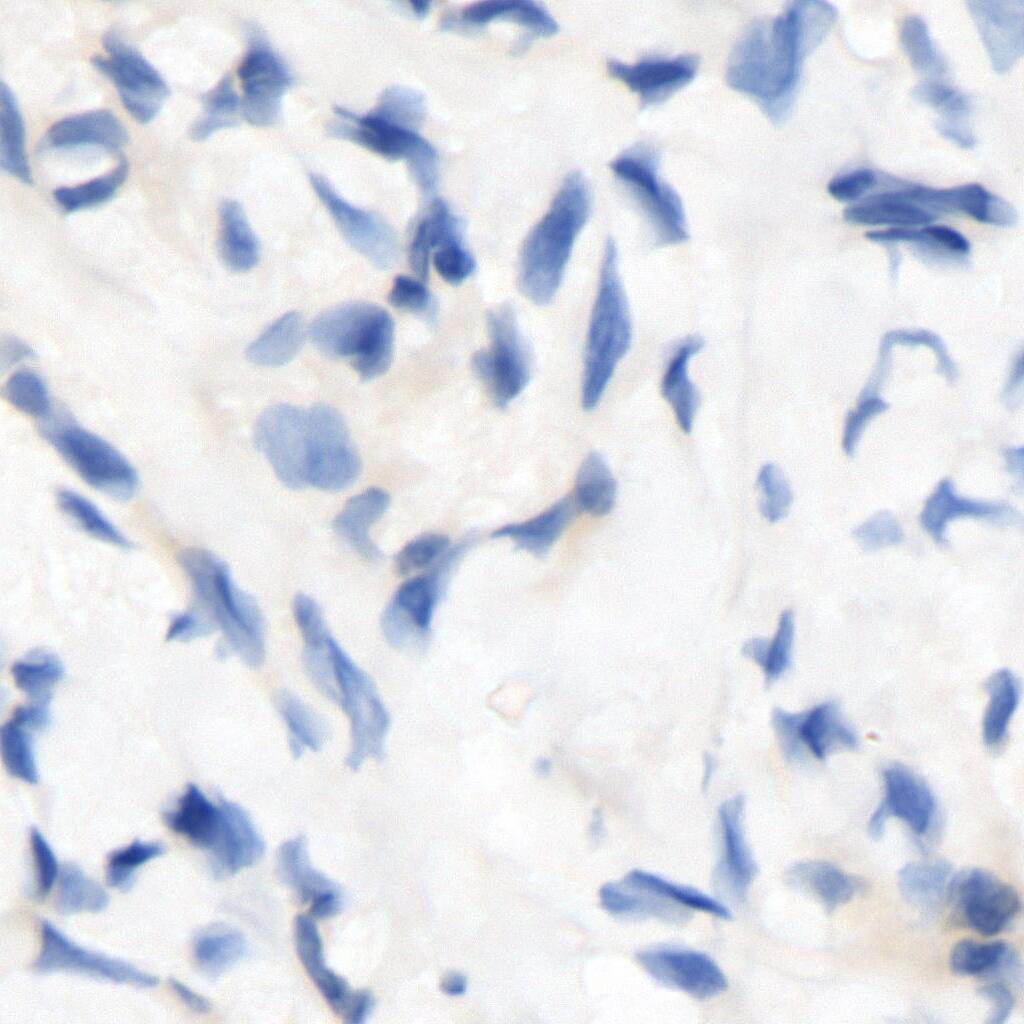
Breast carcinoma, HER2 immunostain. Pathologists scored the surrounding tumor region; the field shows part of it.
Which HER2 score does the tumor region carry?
Region's HER2 IHC score: 0, negative.